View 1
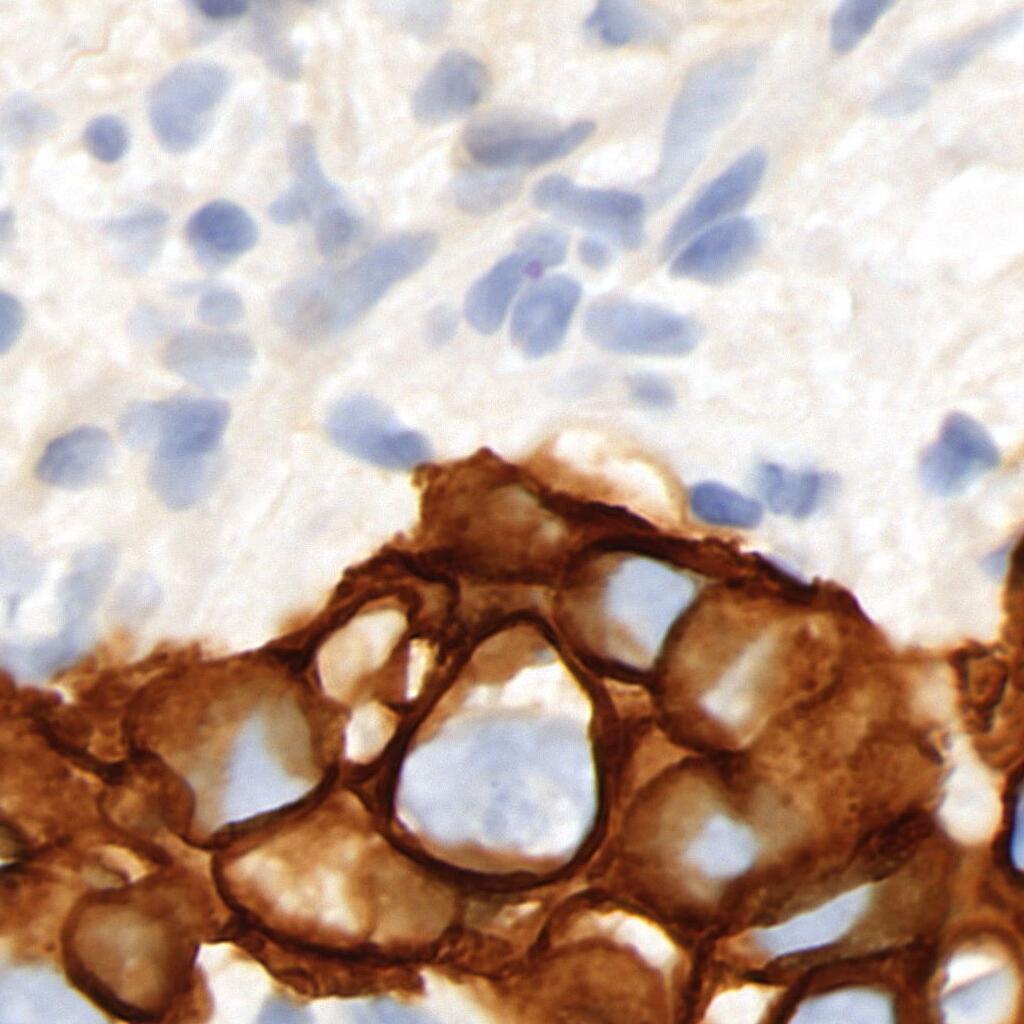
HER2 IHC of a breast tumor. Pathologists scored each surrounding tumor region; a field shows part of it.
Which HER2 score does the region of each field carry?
Region's HER2 IHC score: 3+, positive. This score means intense, complete circumferential membrane staining in over 10% of tumor cells.
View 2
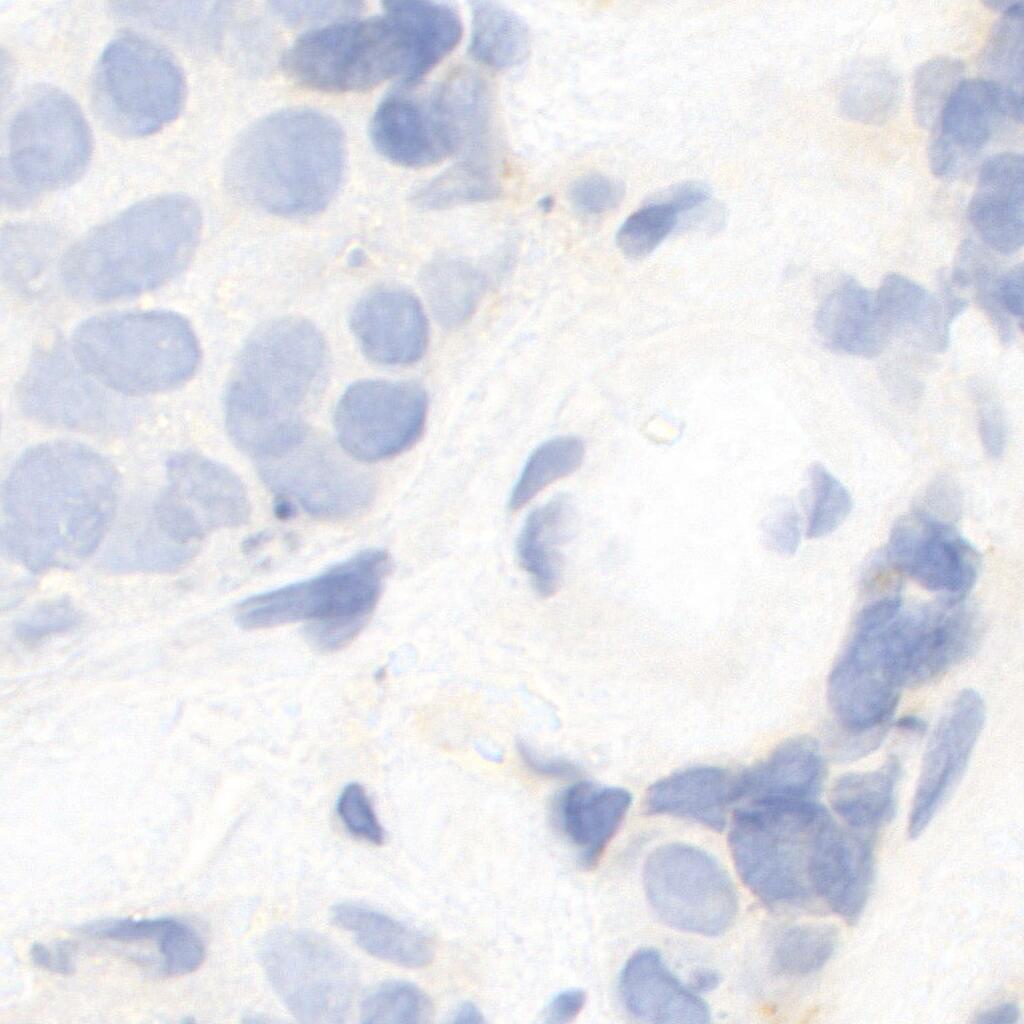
The region scores 0, which is negative.
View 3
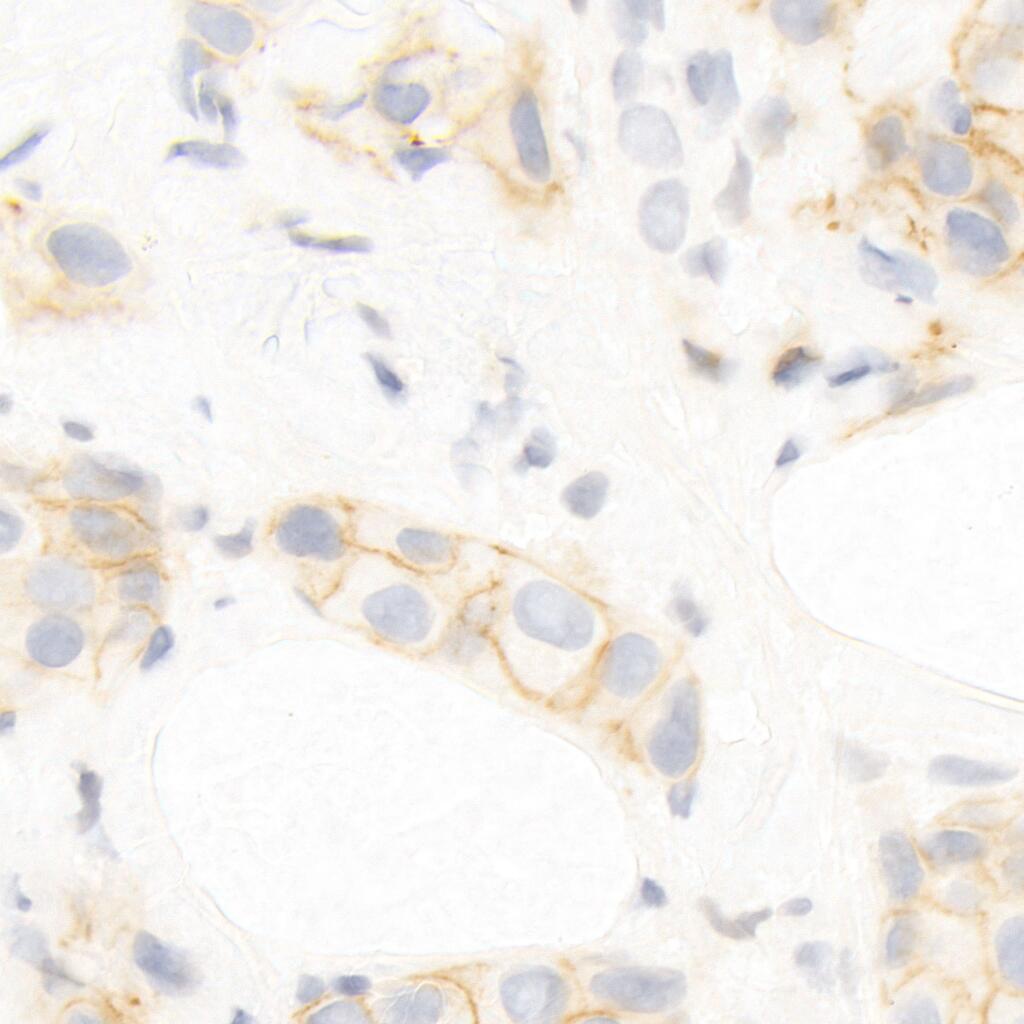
IHC score of the tumor region: 1+, negative.